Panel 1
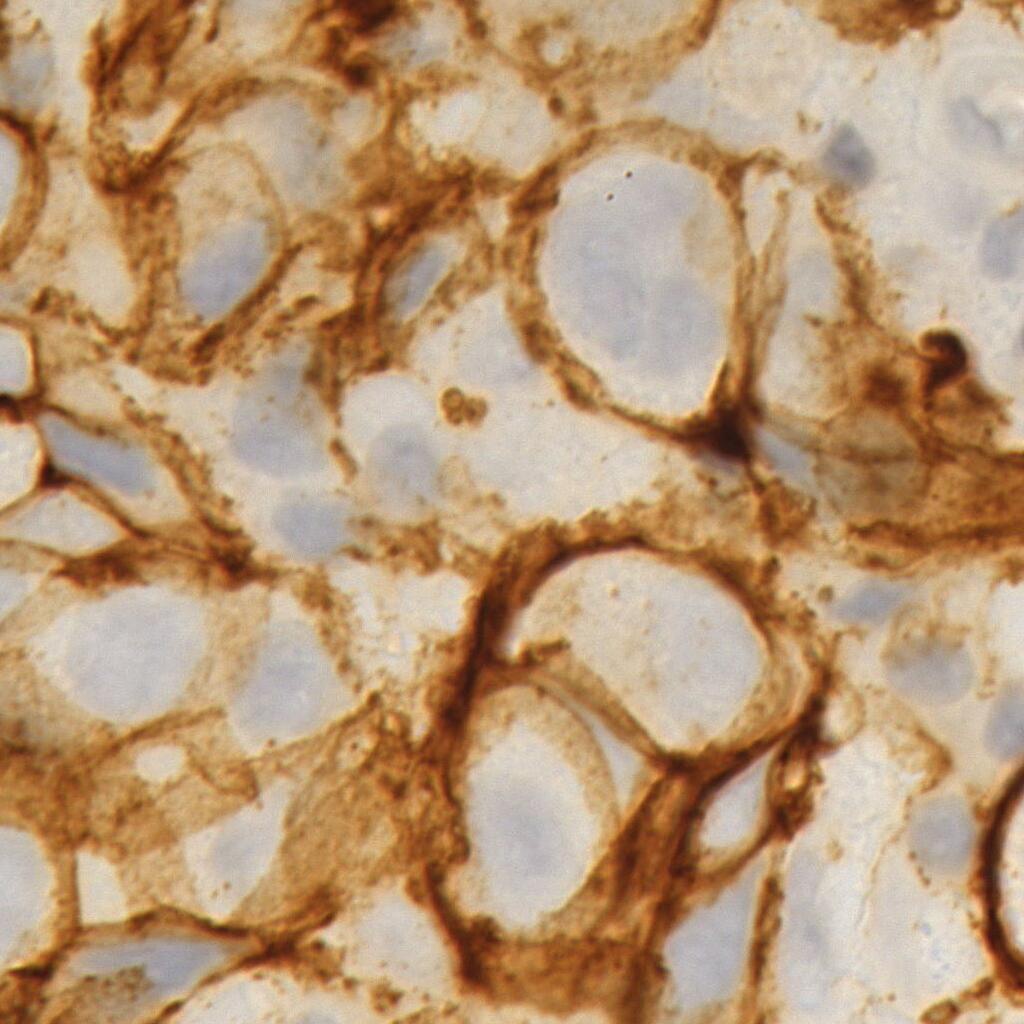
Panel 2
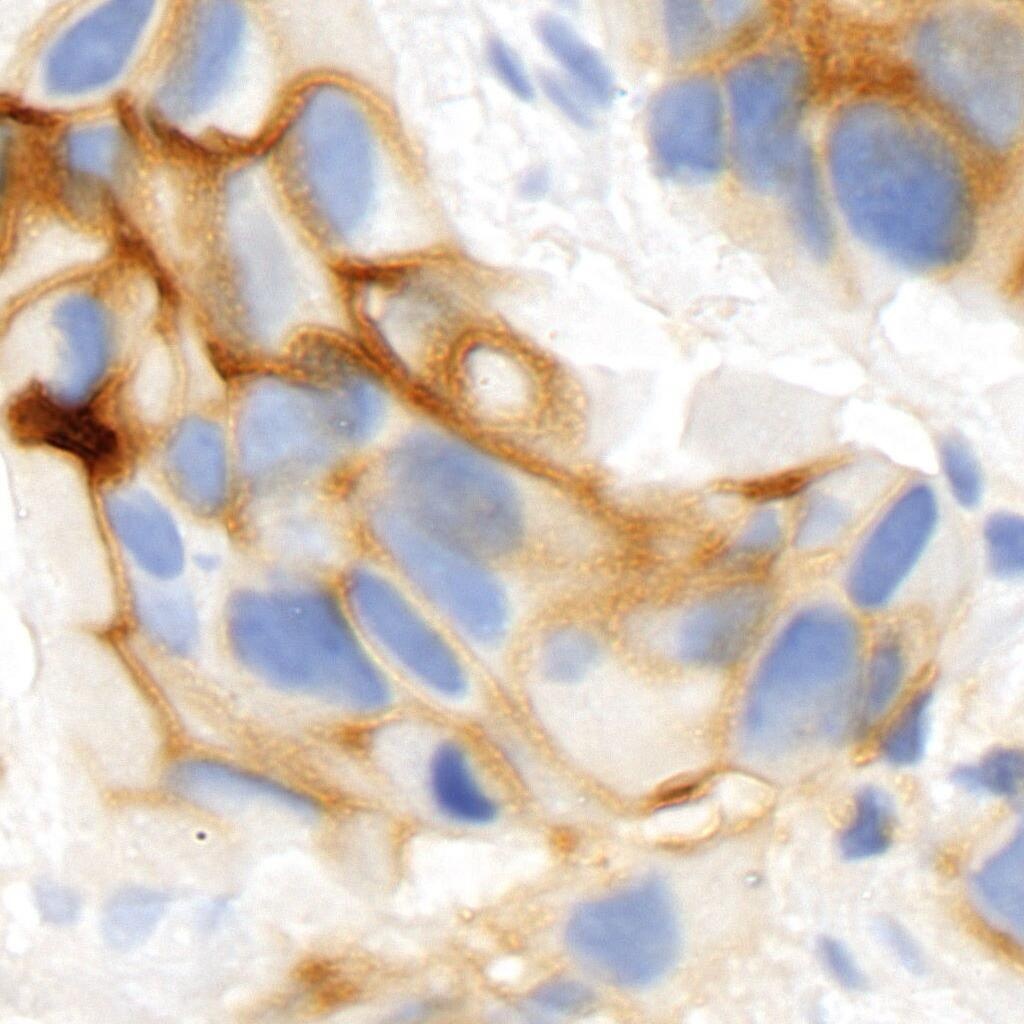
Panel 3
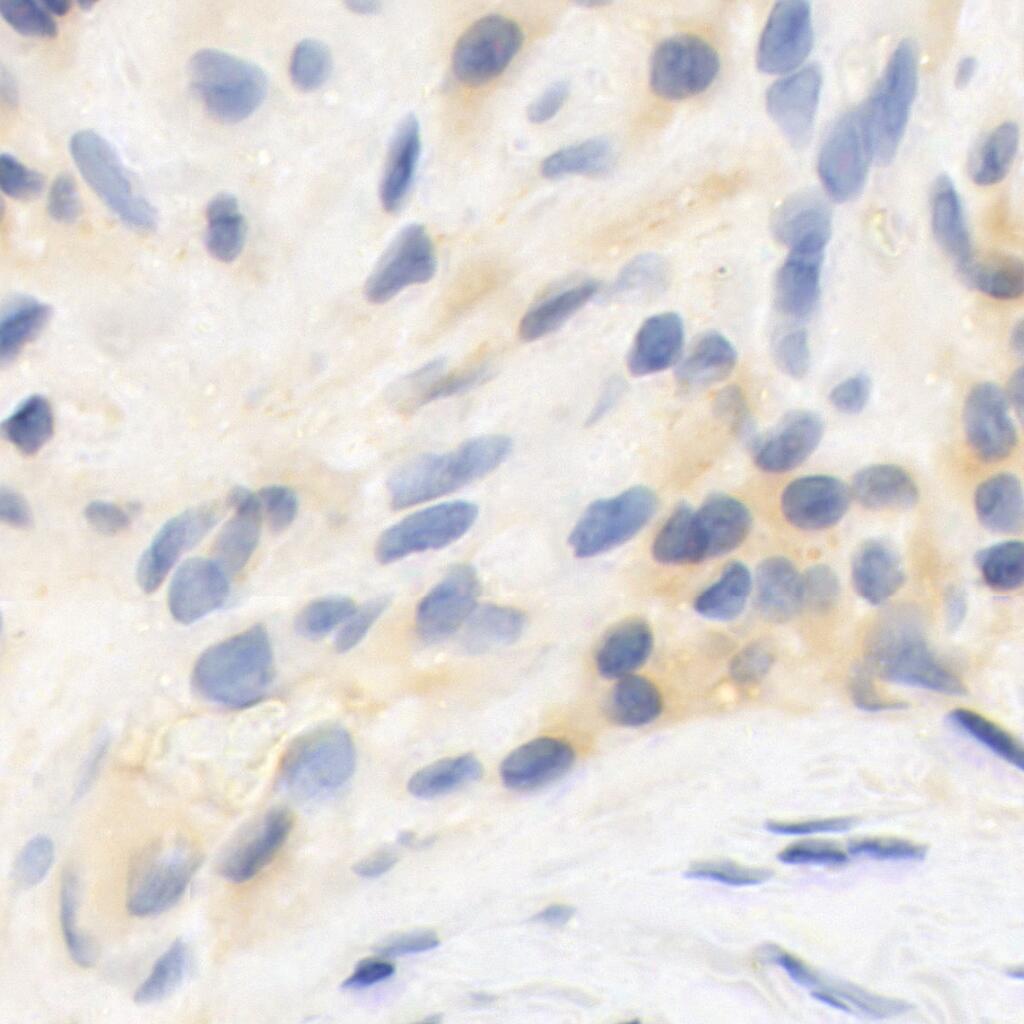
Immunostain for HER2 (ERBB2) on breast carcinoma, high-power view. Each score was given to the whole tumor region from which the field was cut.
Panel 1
{"region_her2_ihc_score": "3+", "interpretation": "positive"}
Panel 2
{"region_her2_ihc_score": "2+", "interpretation": "equivocal"}
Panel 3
{"region_her2_score": "1+", "interpretation": "negative"}